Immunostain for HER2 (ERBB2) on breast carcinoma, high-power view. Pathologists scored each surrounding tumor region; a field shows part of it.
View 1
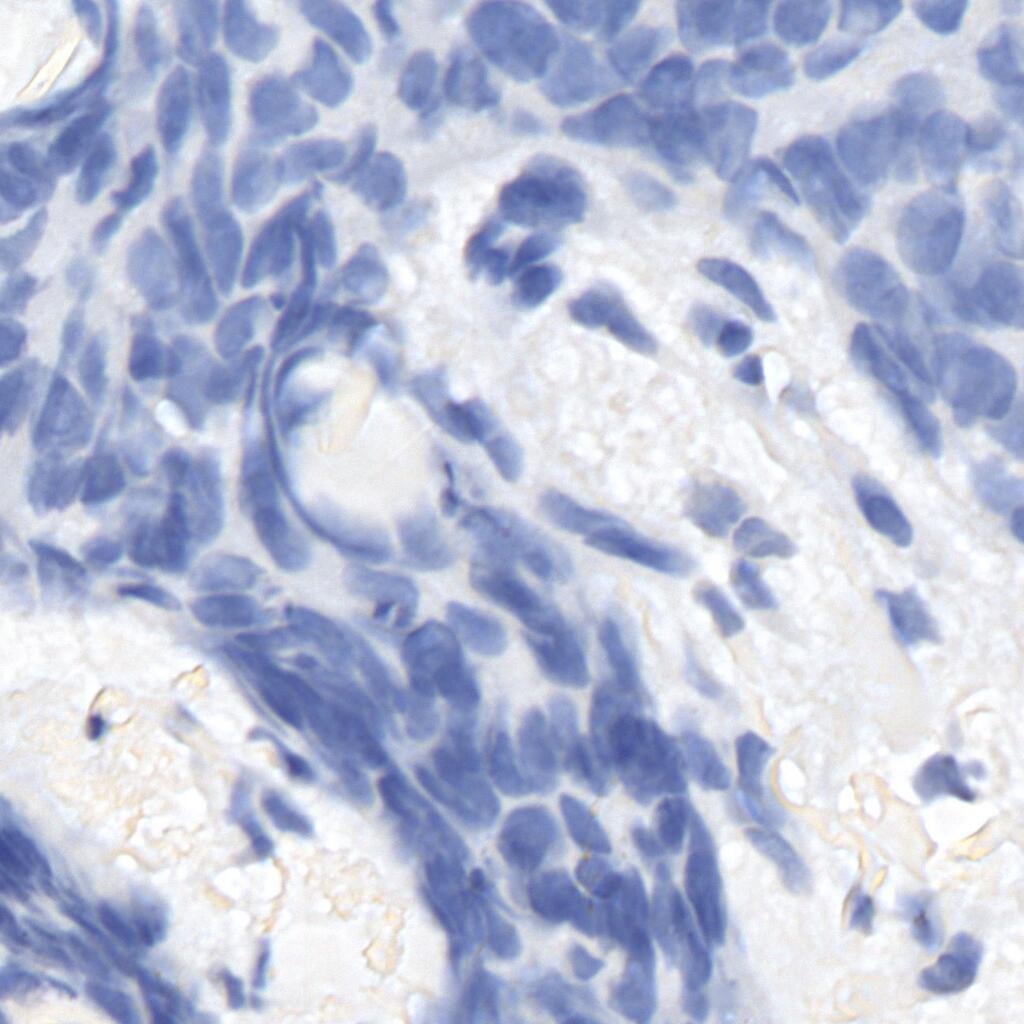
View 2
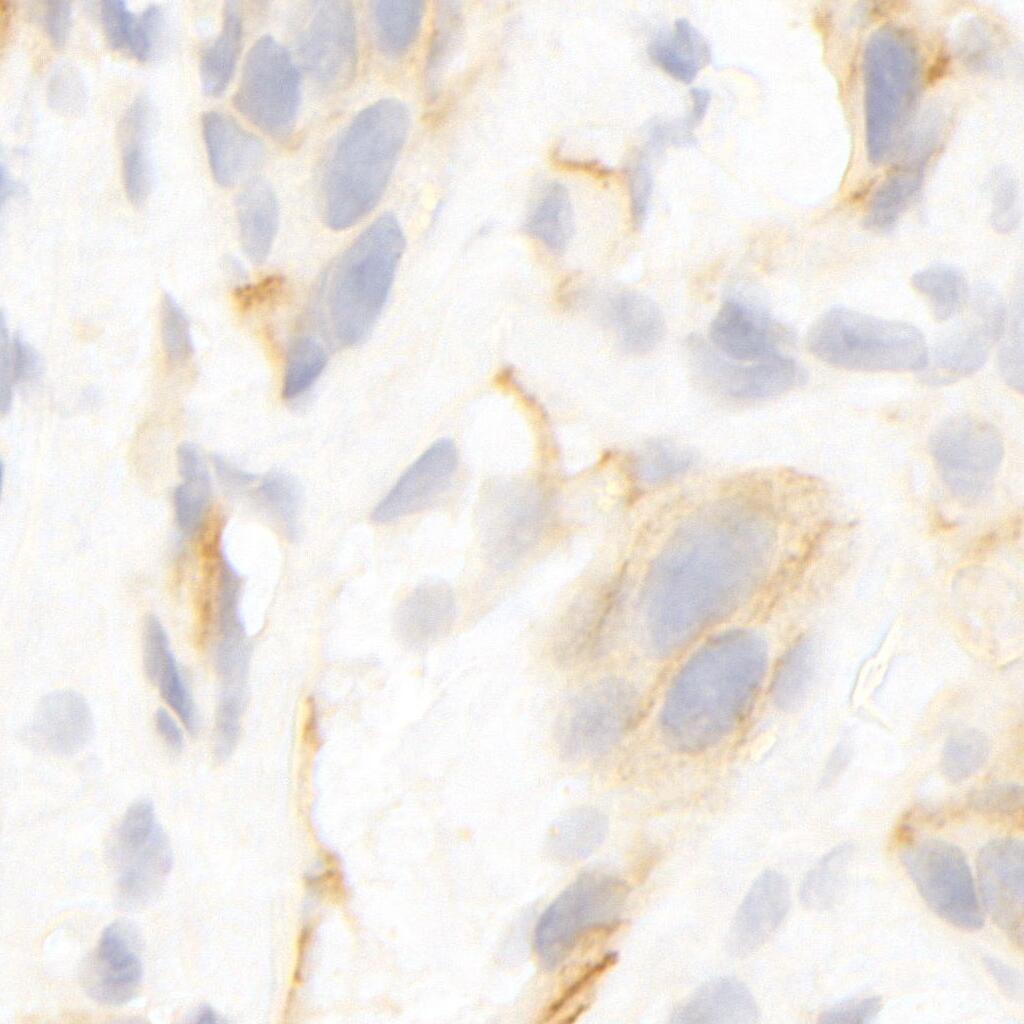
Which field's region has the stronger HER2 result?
The region of View 2 (1+) scores higher than the region of View 1 (0).
View 1: negative.
View 2: negative.